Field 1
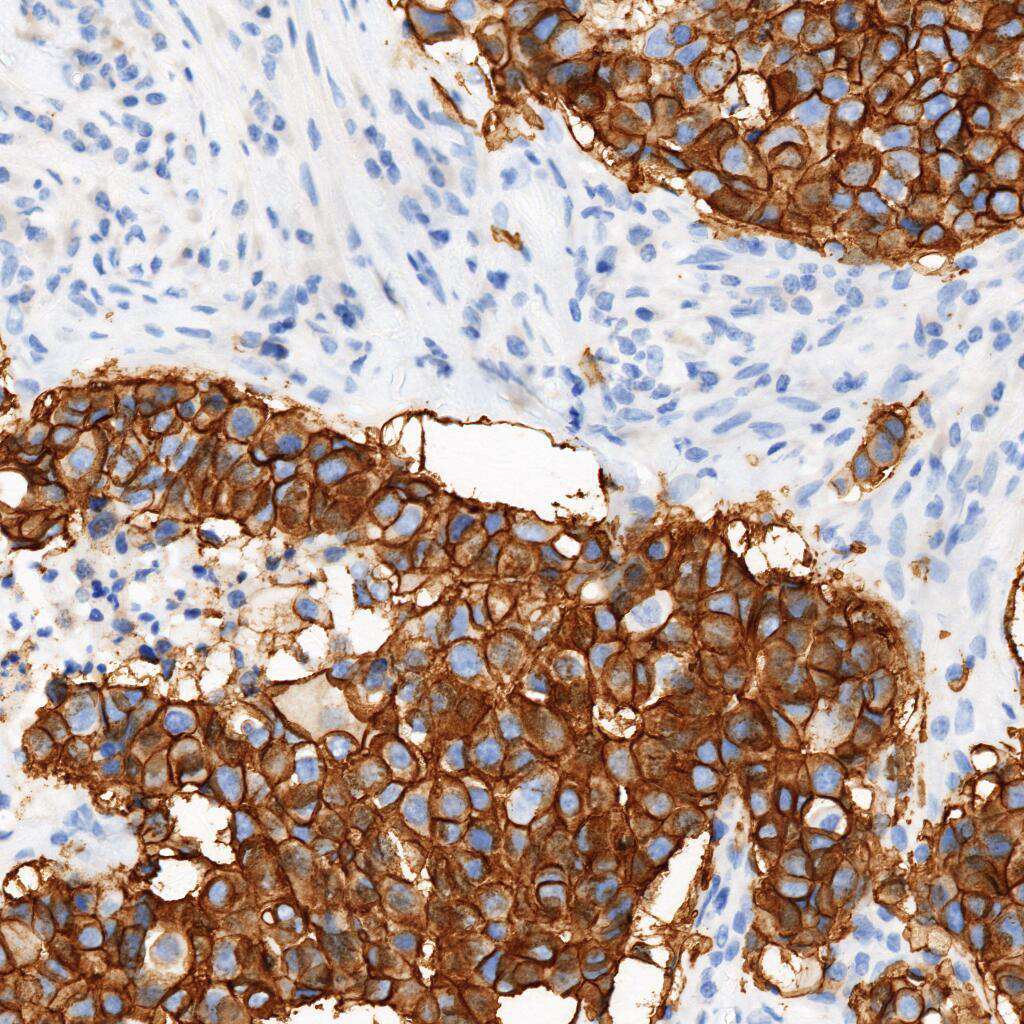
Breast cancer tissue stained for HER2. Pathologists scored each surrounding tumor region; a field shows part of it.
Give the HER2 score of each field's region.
IHC score of the tumor region: 3+, positive. This score means strong, complete circumferential membrane staining in more than 10% of tumor cells.
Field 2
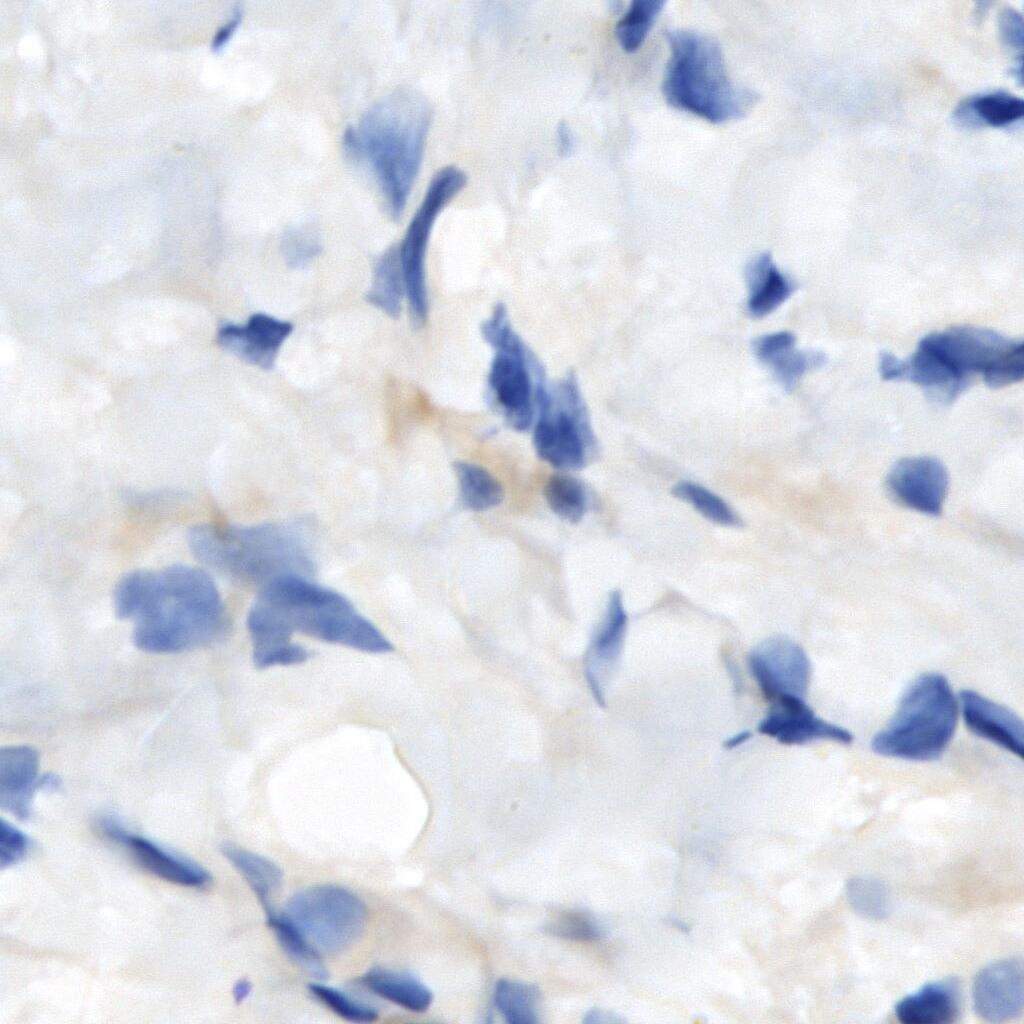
HER2 score of the region: 0, negative.
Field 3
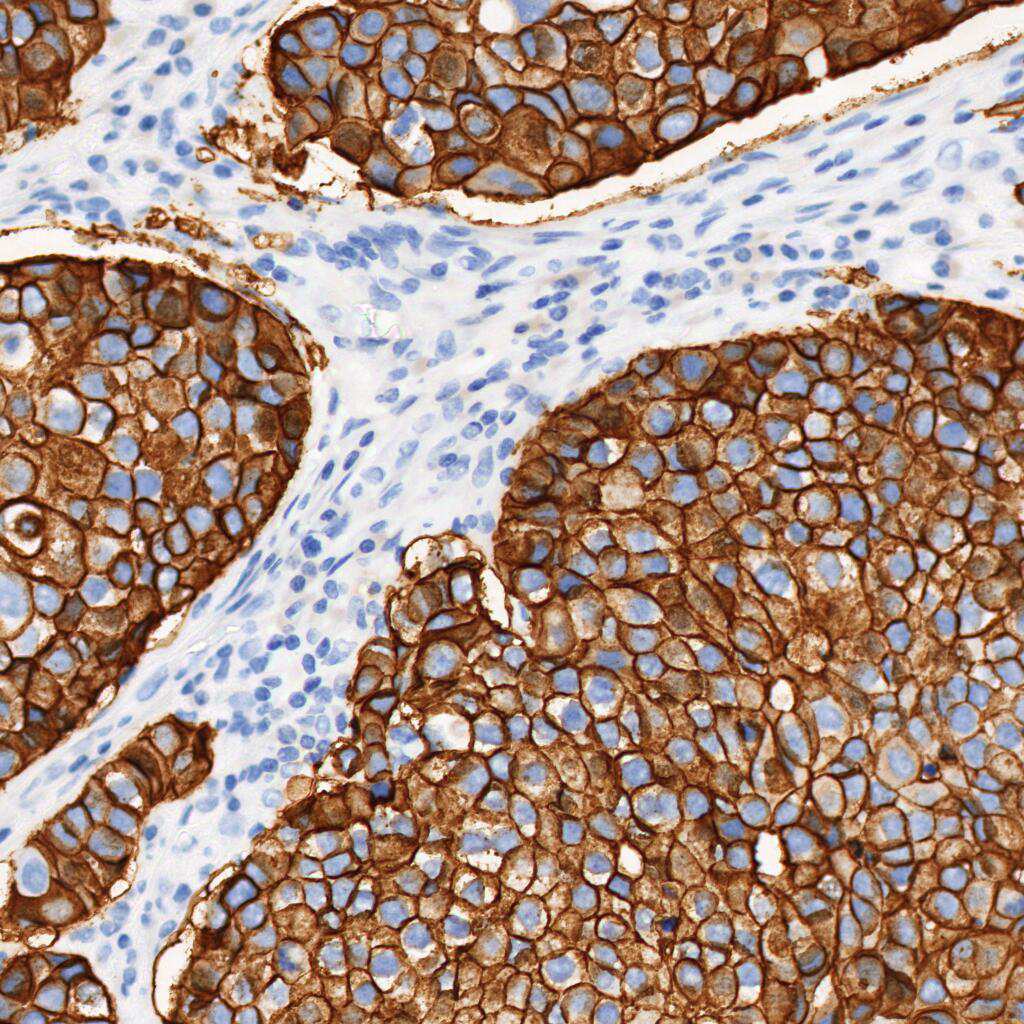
HER2 score of the region: 3+ (positive).
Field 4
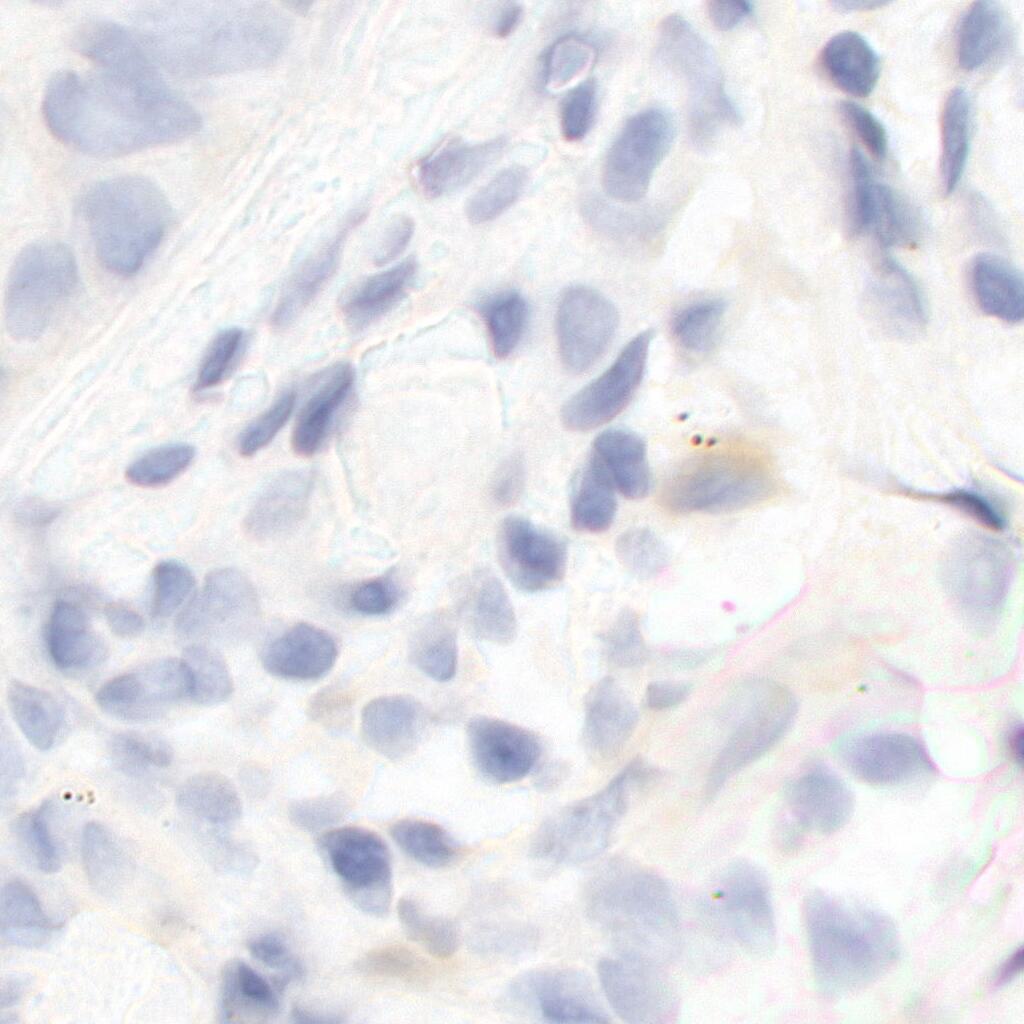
The region is negative for HER2 by immunohistochemistry (score 0).